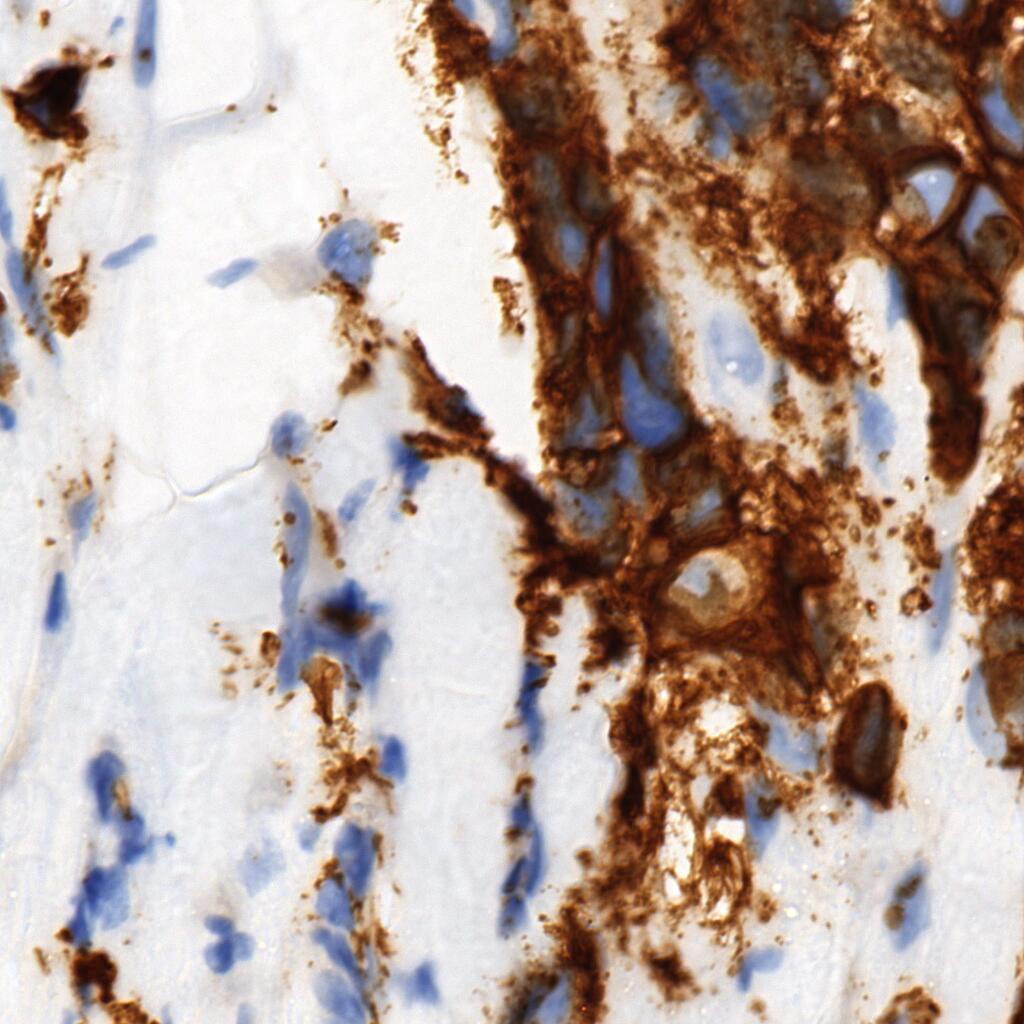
Breast cancer tissue stained for HER2.
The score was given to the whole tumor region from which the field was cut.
{"region_her2_score": "3+", "interpretation": "positive"}